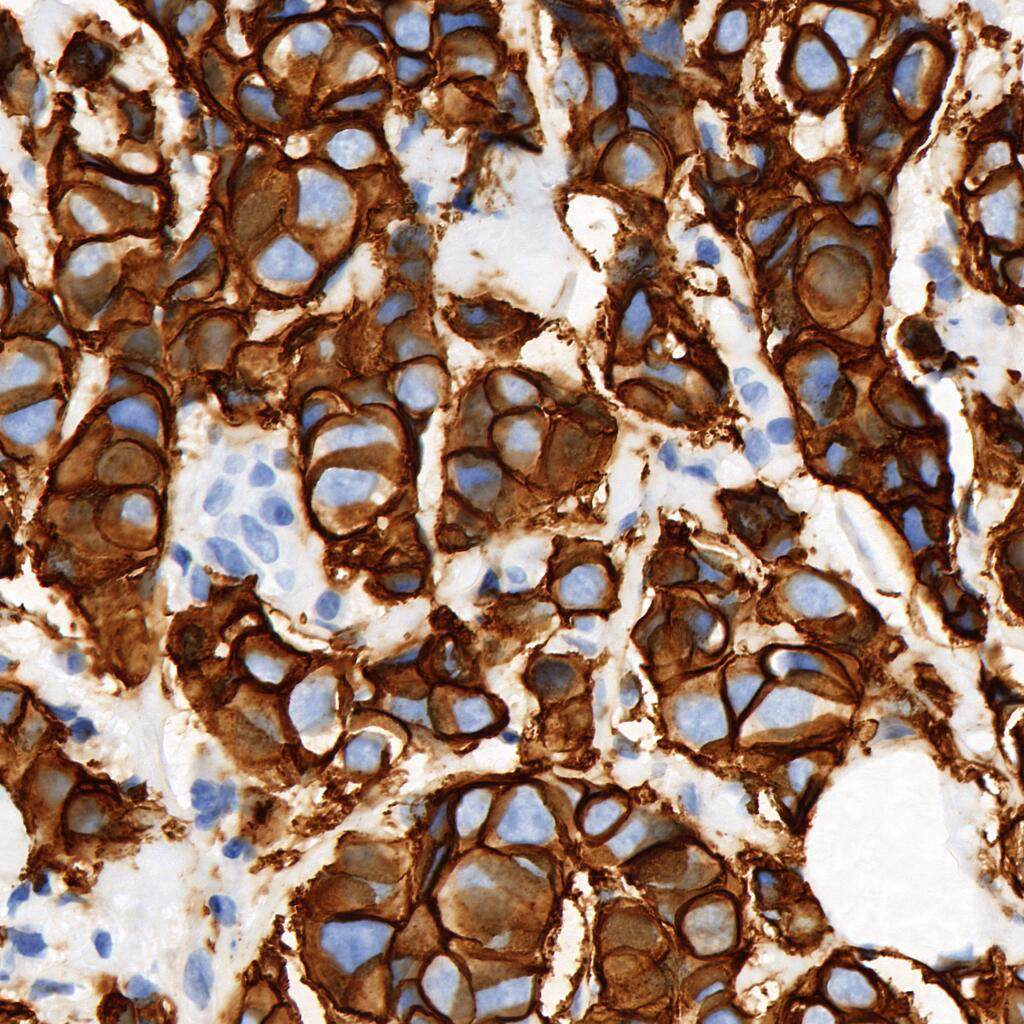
HER2 immunohistochemistry of breast cancer at high magnification.
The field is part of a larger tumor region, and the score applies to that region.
IHC score of the tumor region: 3+, positive.